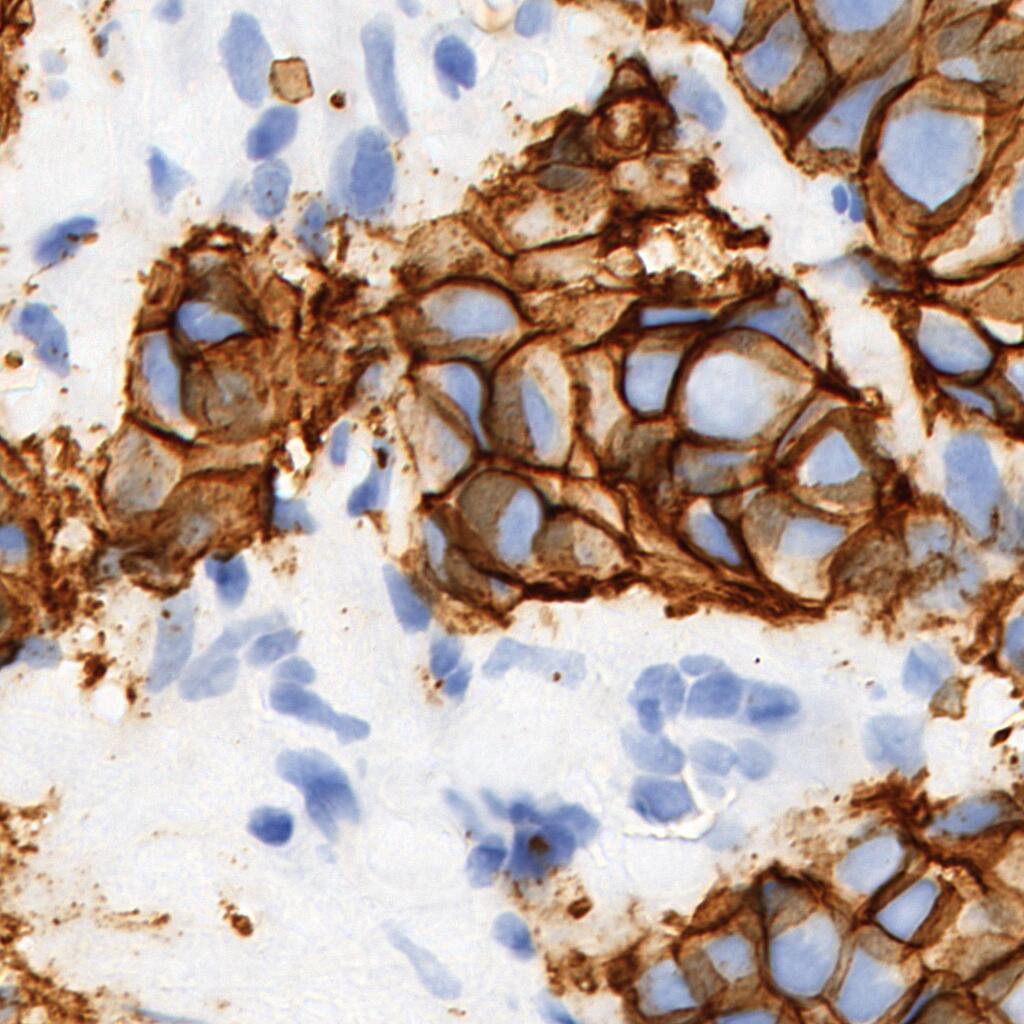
HER2 IHC of a breast tumor.
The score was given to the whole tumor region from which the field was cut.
{"region_her2_ihc_score": "3+", "interpretation": "positive"}